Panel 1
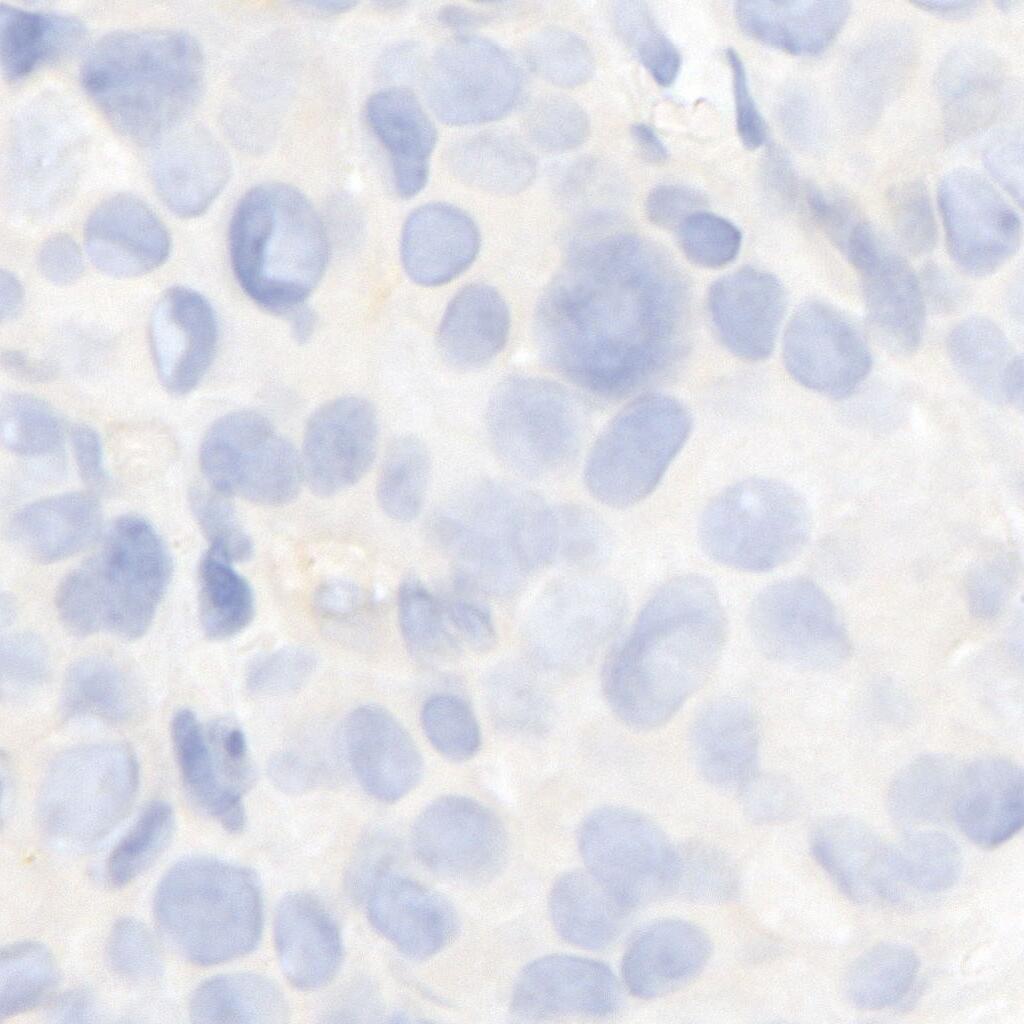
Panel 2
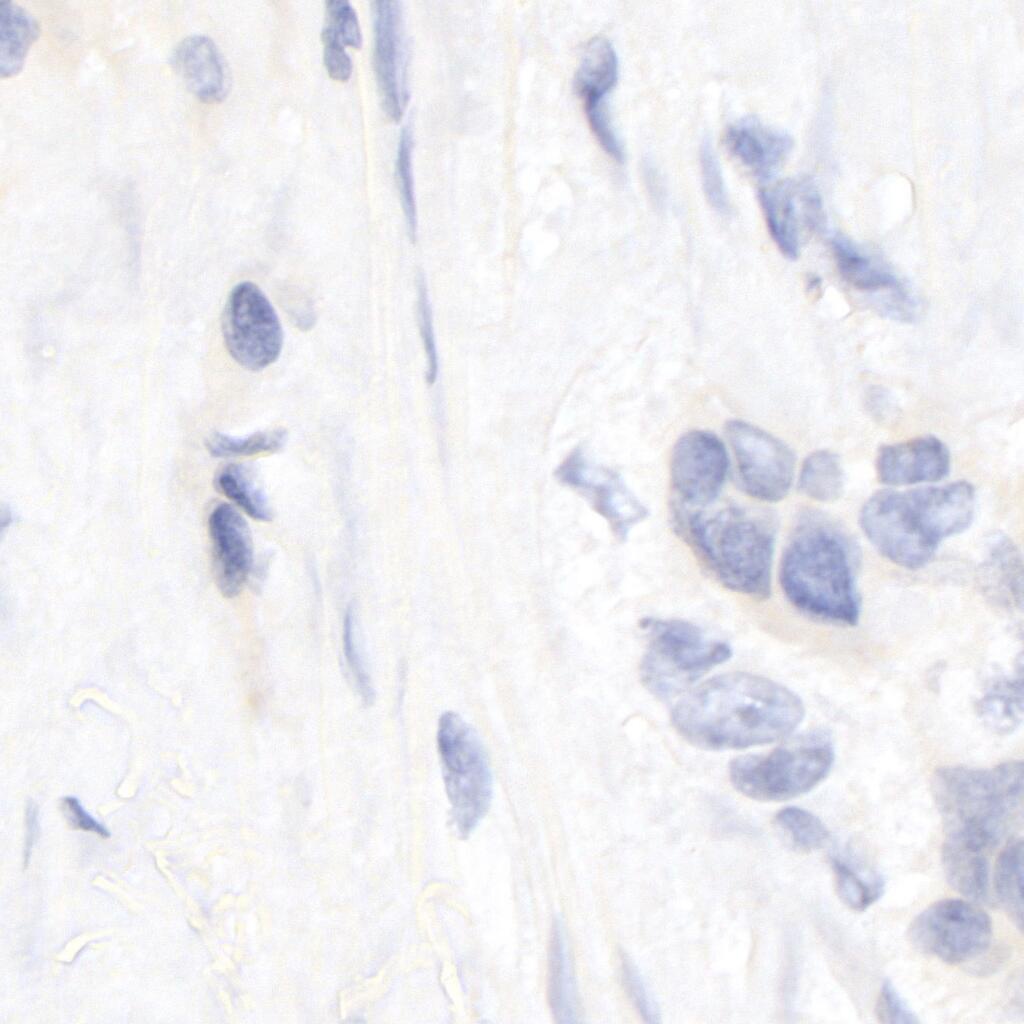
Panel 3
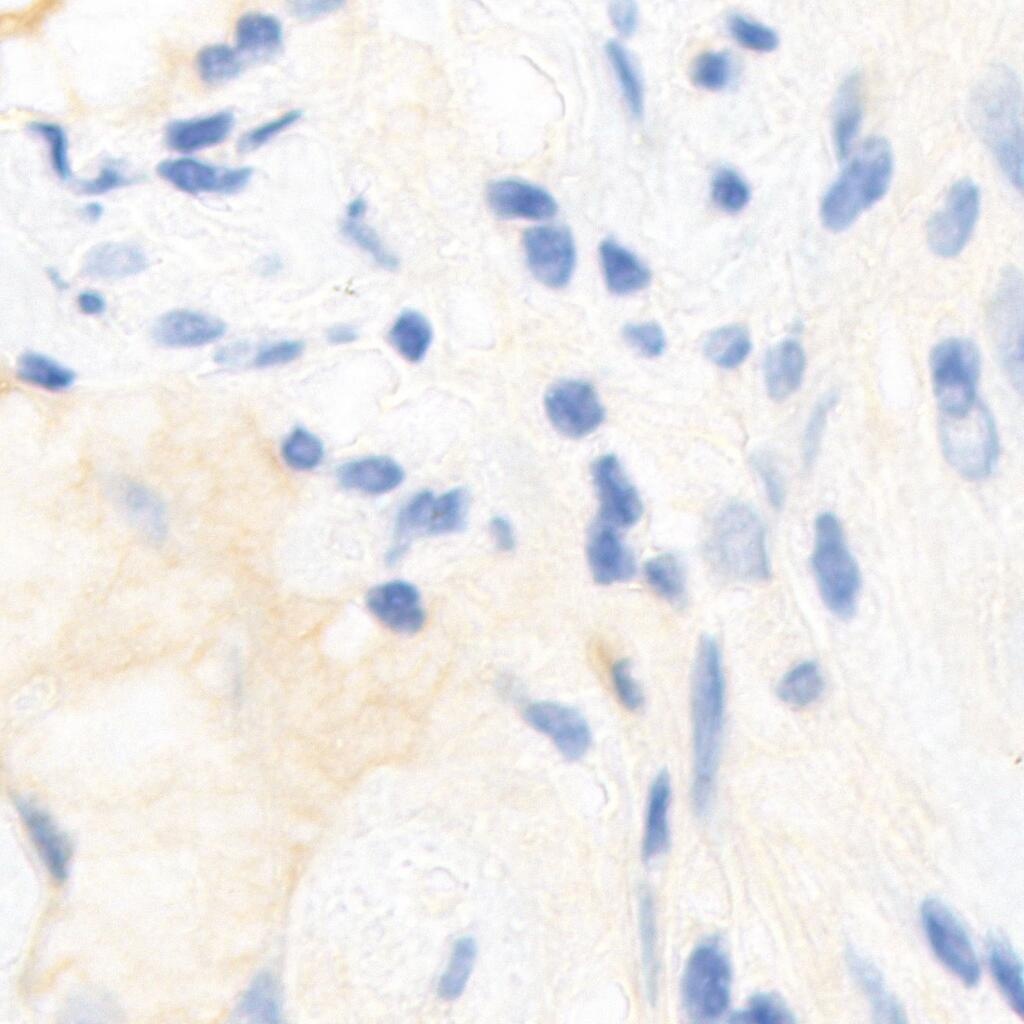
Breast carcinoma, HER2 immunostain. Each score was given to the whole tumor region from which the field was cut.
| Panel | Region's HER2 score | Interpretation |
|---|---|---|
| 1 | 0 | negative |
| 2 | 0 | negative |
| 3 | 0 | negative |